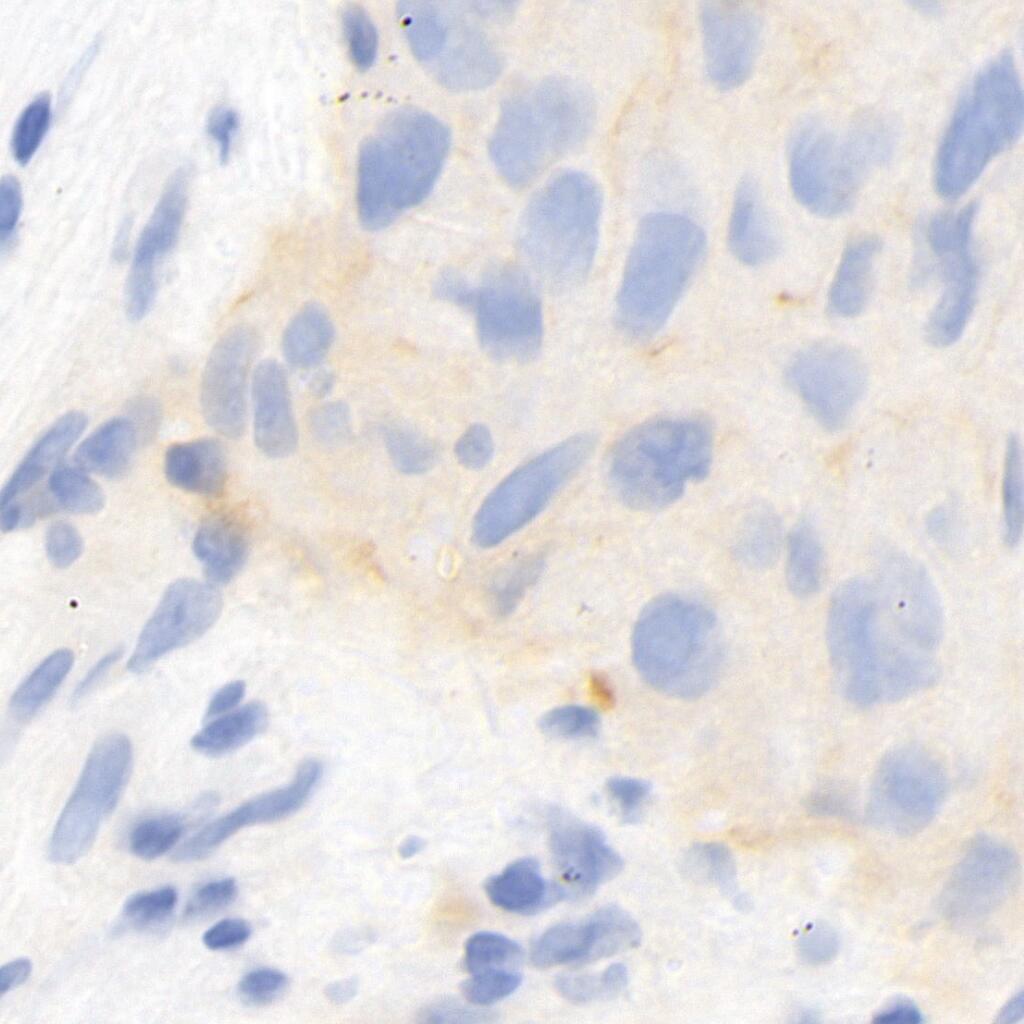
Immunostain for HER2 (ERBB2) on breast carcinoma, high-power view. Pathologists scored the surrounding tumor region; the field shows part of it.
Region's HER2 IHC score: 0
Interpretation: negative